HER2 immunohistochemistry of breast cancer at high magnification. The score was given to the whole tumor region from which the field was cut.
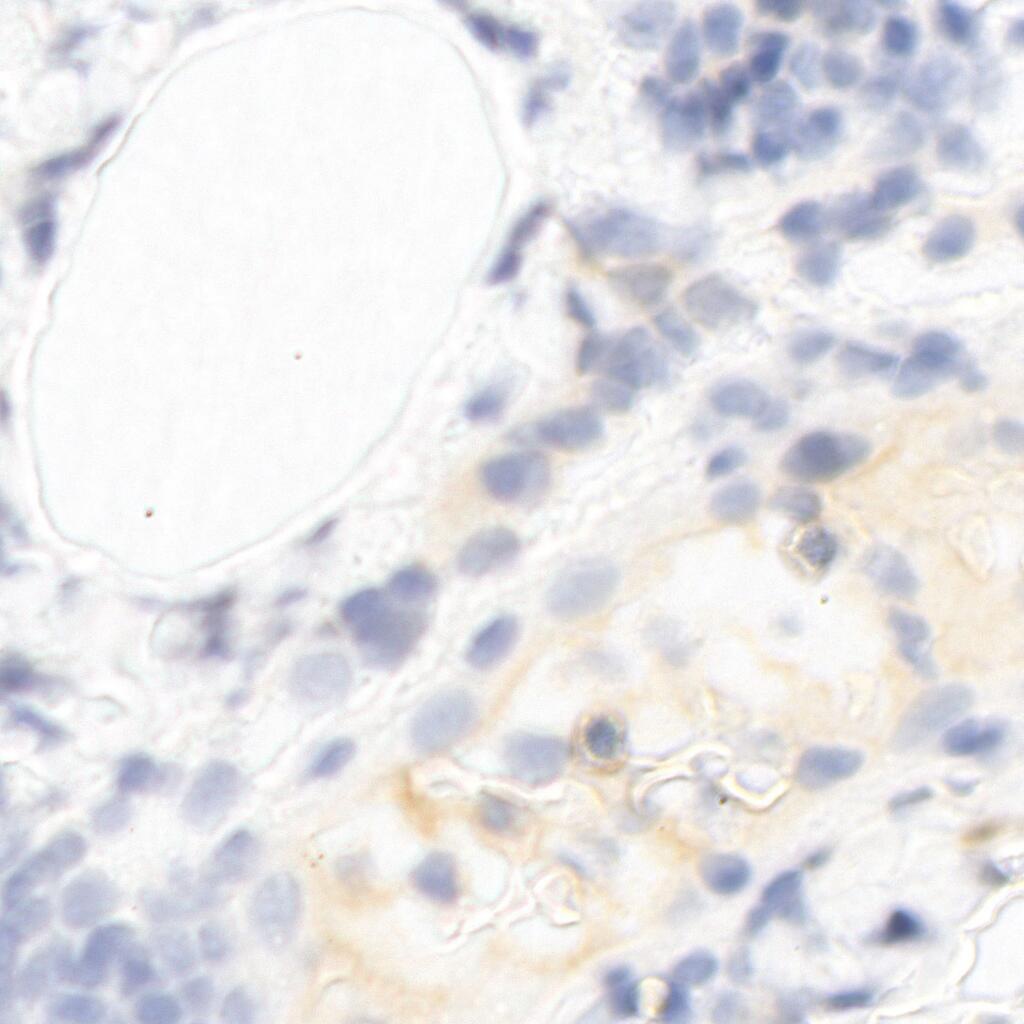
{"region_her2_score": "0", "interpretation": "negative"}